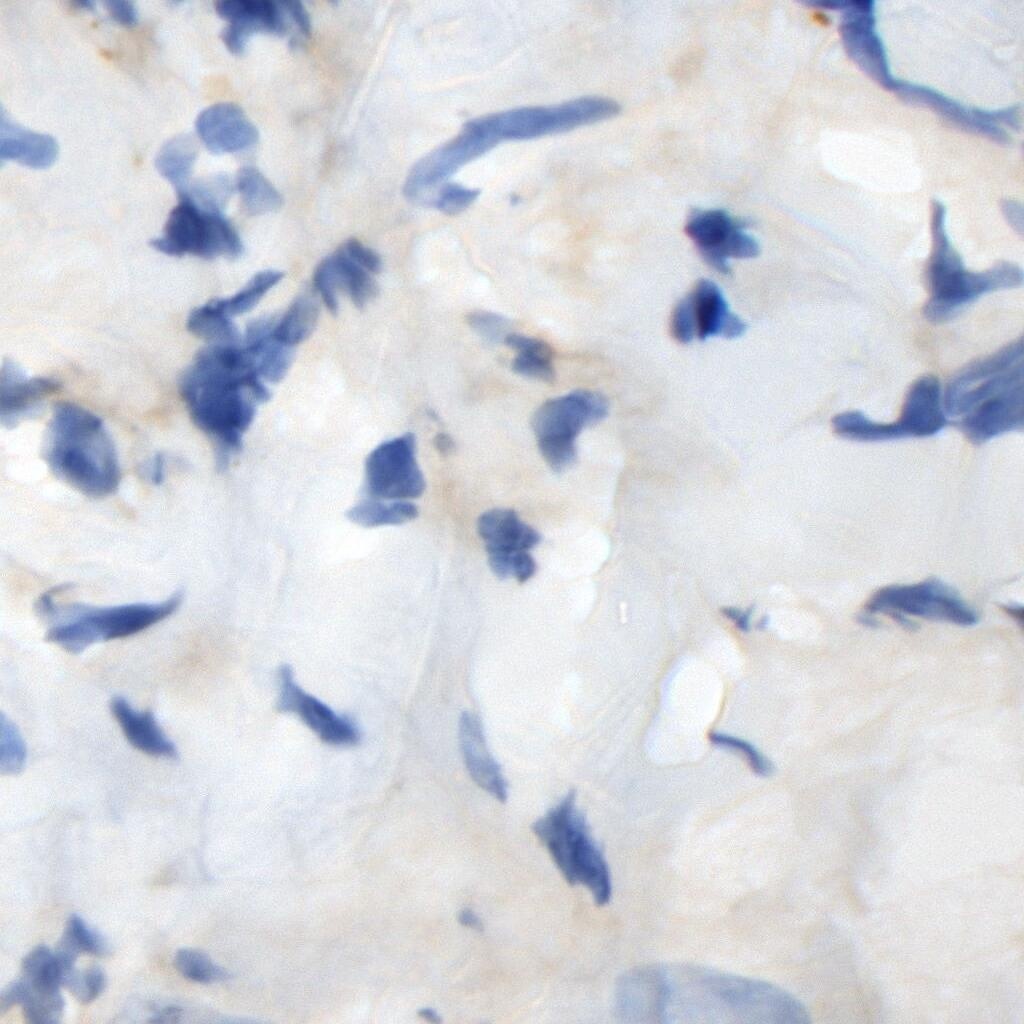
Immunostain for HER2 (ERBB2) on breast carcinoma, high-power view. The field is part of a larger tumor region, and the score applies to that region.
{"region_her2_ihc_score": "0", "interpretation": "negative"}